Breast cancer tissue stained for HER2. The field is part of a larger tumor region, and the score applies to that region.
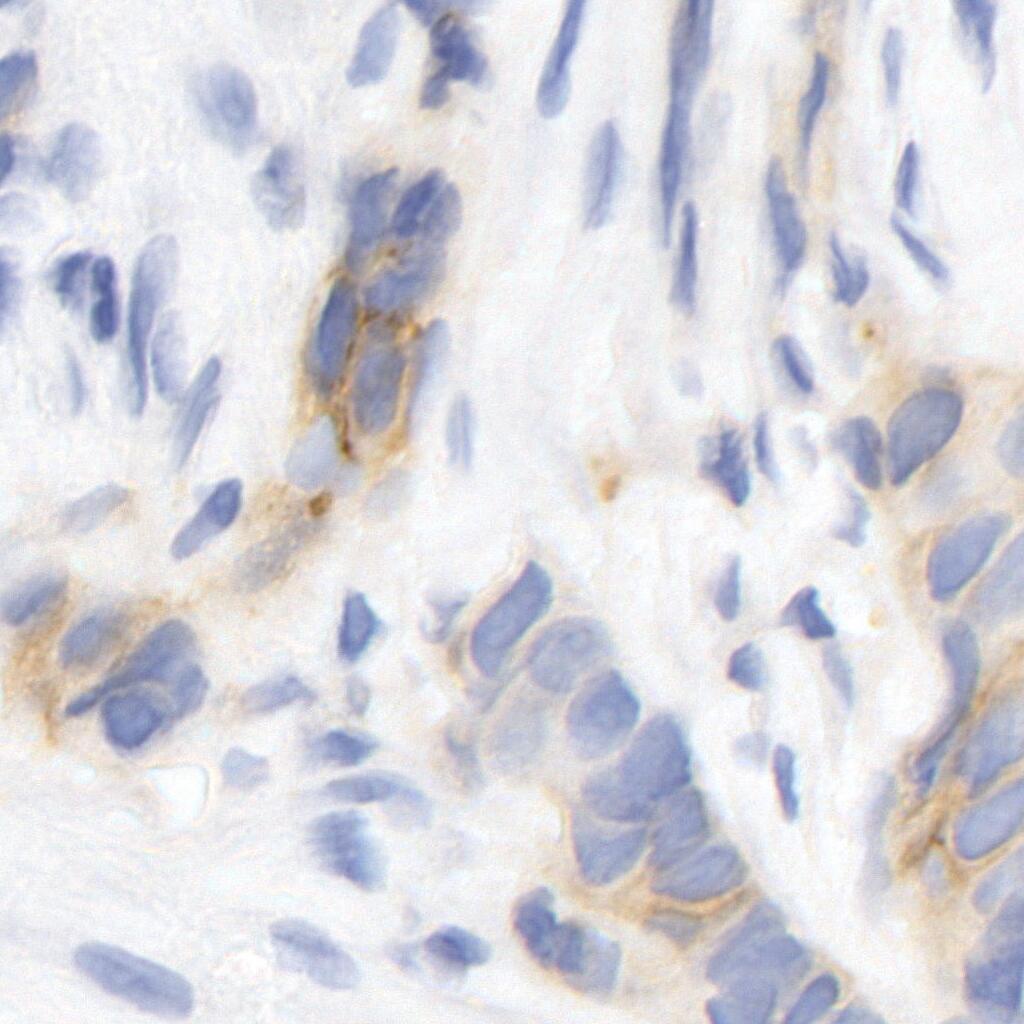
Region's HER2 IHC score: 1+
Interpretation: negative